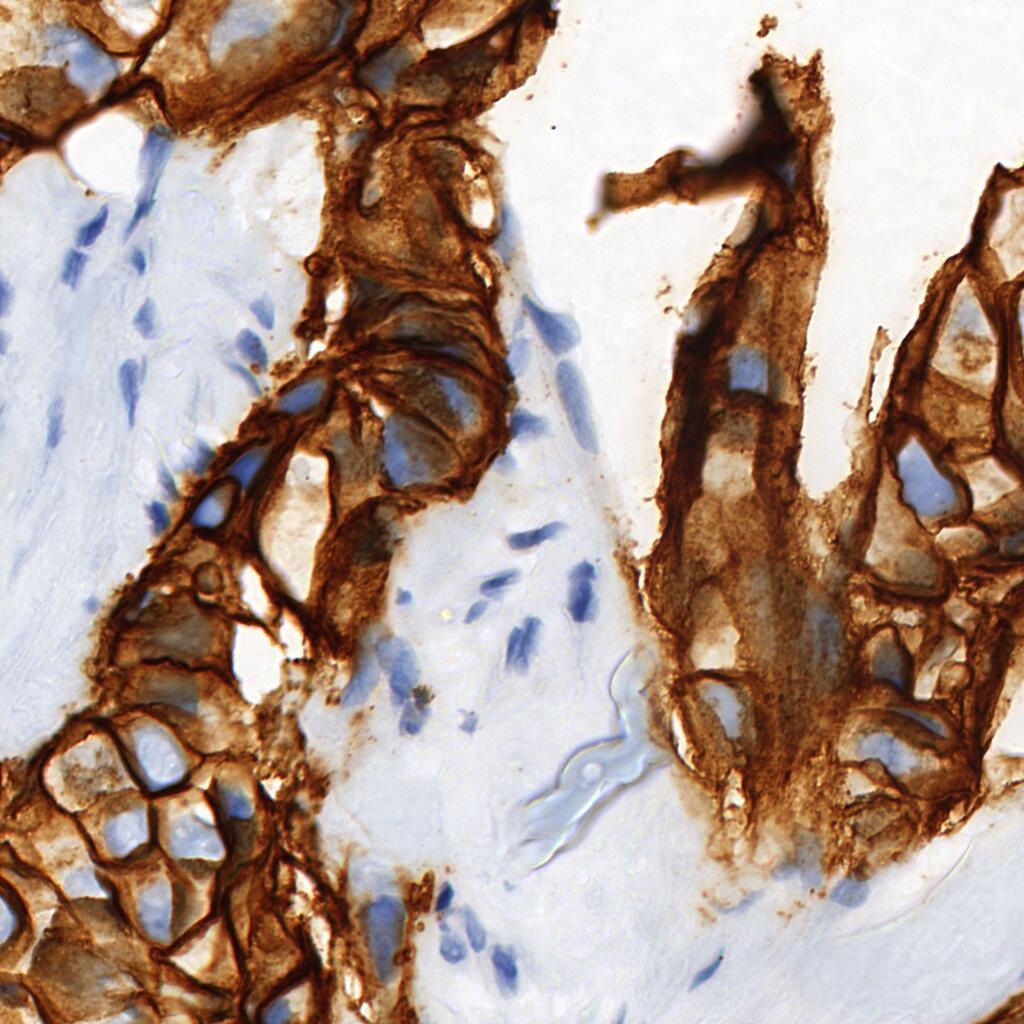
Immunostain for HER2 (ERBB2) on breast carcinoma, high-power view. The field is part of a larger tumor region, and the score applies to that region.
Region's HER2 IHC score: 3+ (positive).